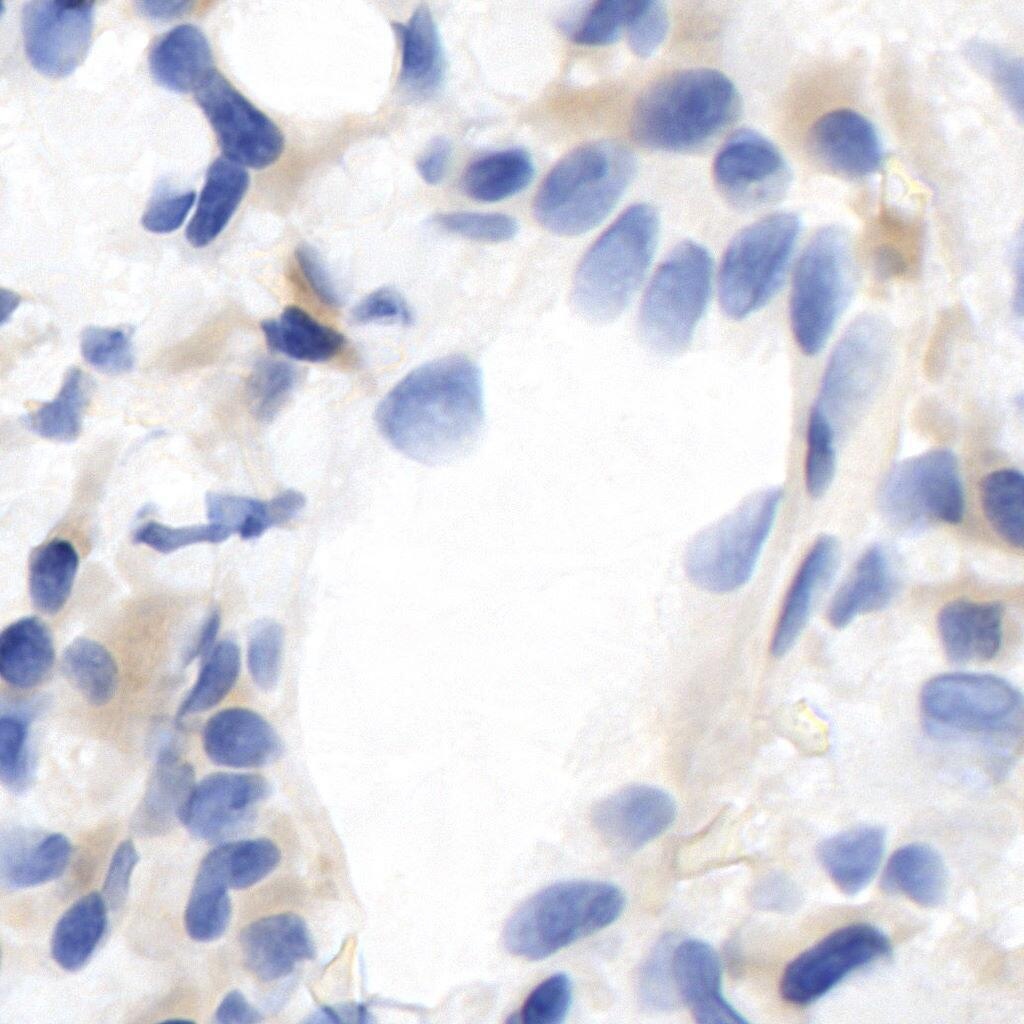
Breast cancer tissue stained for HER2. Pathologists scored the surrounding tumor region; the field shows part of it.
IHC score of the tumor region: 0
Interpretation: negative